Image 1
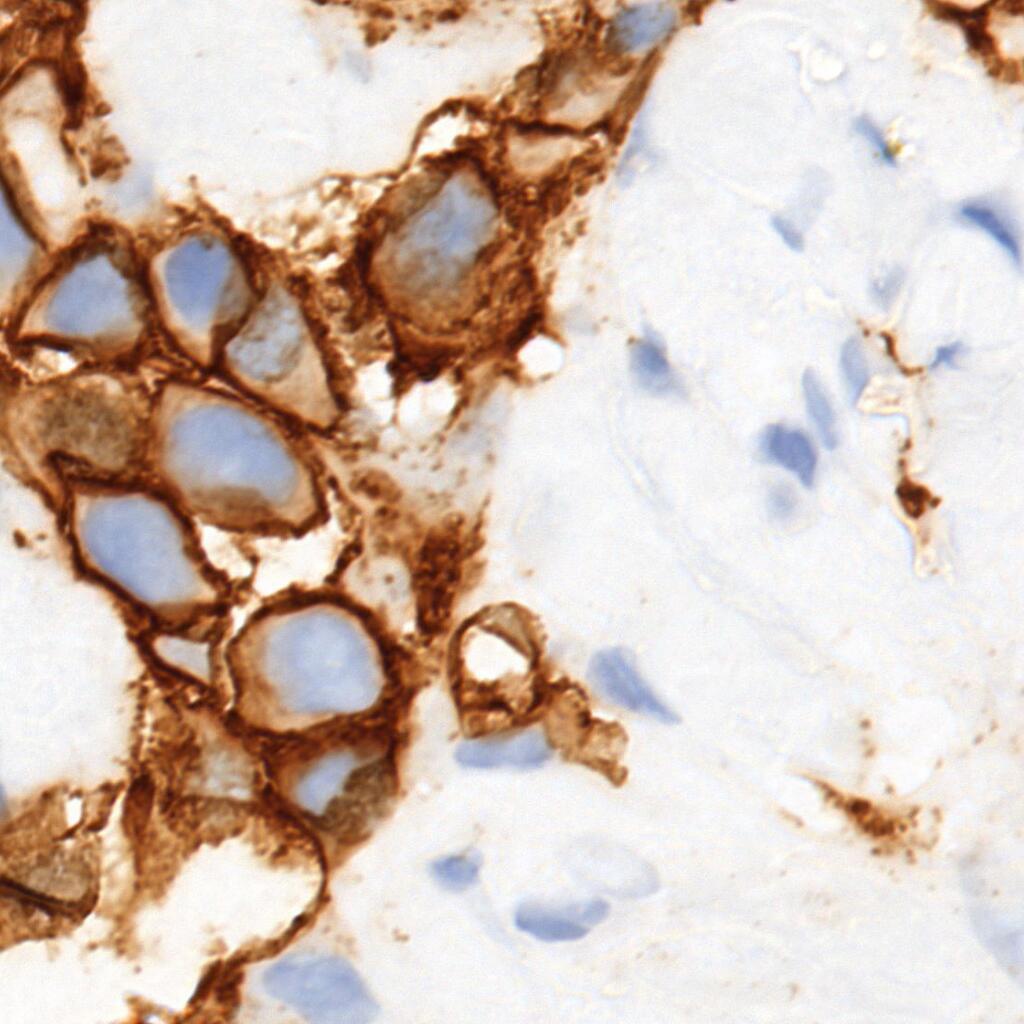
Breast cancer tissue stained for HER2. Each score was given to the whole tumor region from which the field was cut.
{"region_her2_score": "3+", "interpretation": "positive"}
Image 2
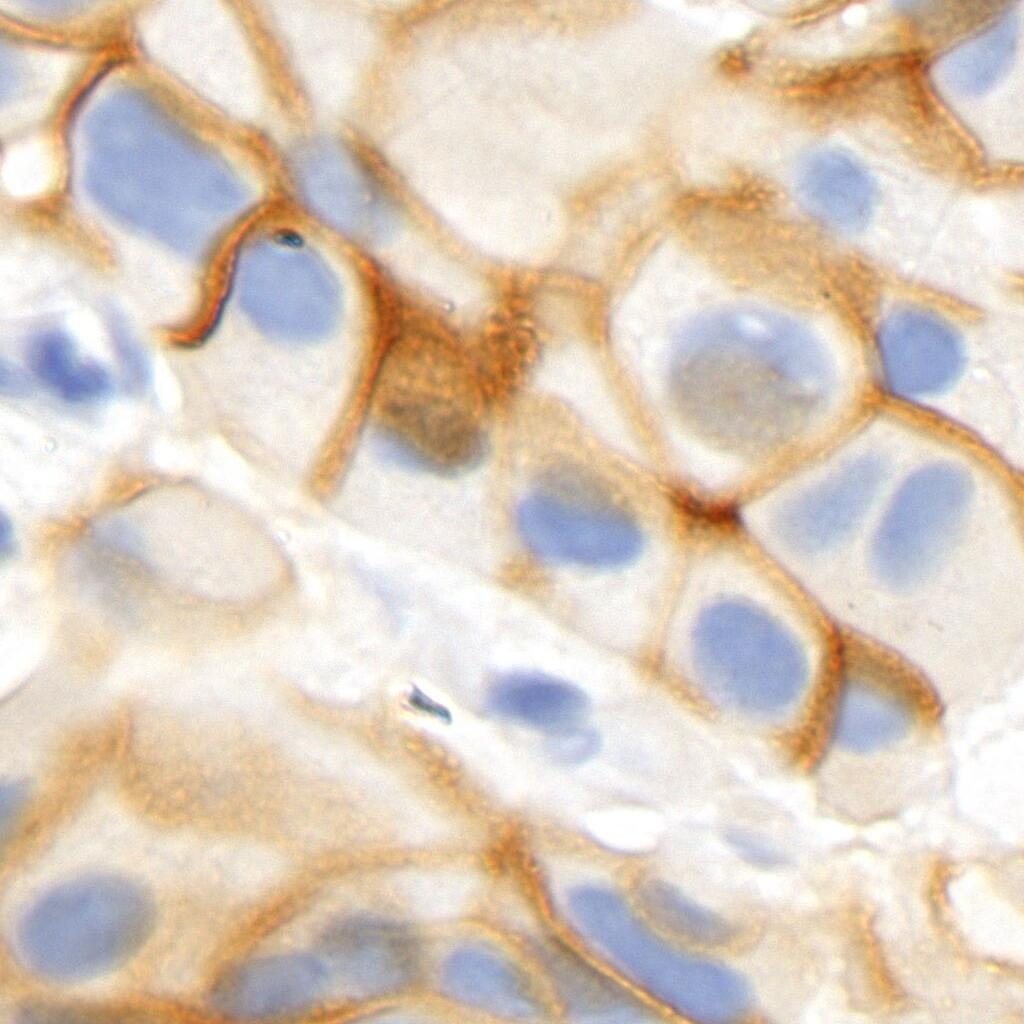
{"region_her2_ihc_score": "2+", "interpretation": "equivocal"}
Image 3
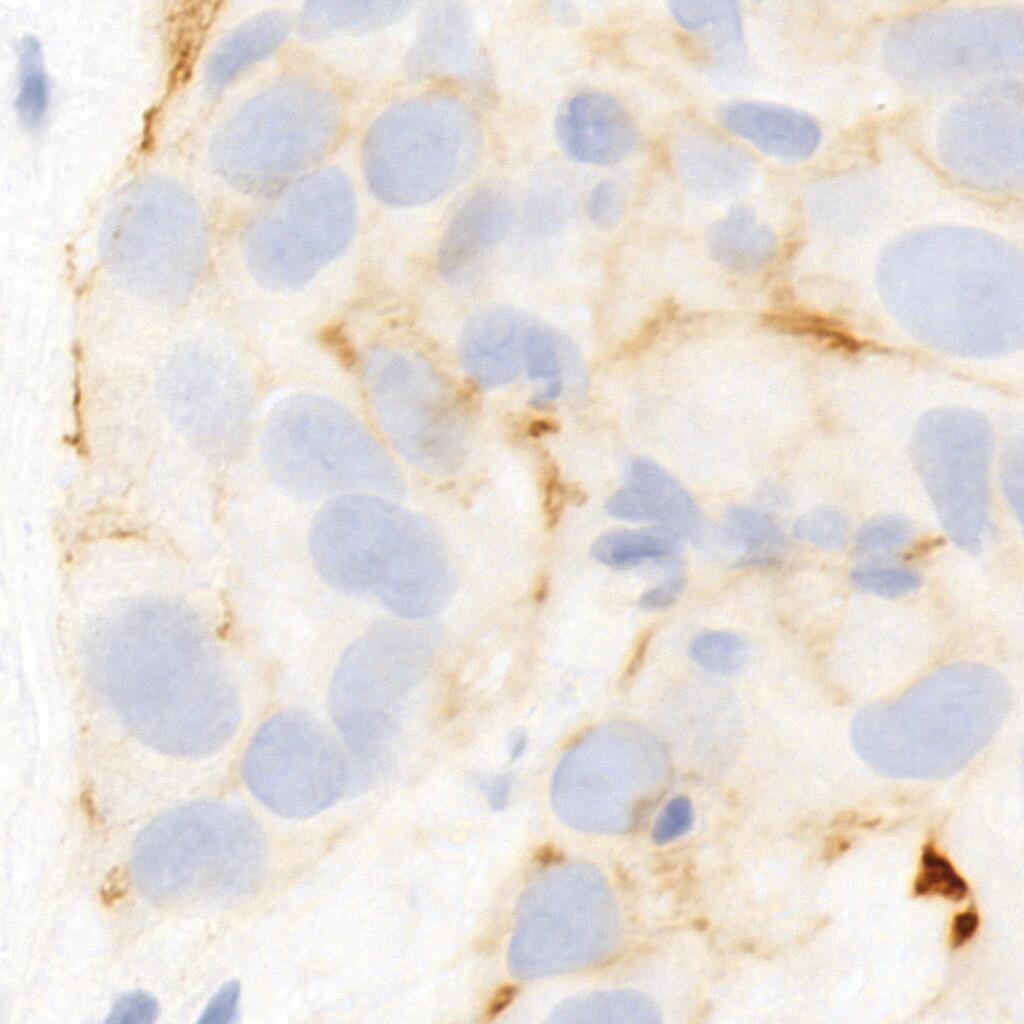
{"region_her2_score": "1+", "interpretation": "negative"}